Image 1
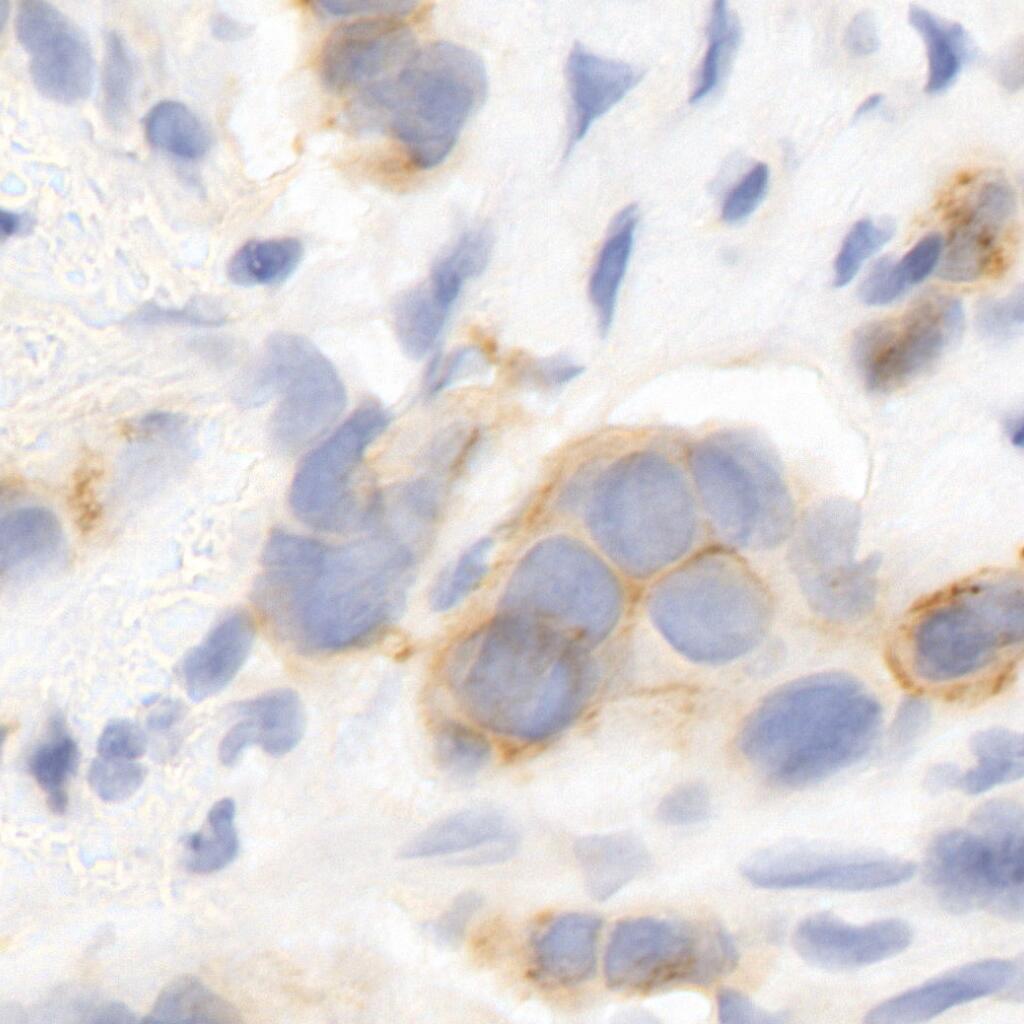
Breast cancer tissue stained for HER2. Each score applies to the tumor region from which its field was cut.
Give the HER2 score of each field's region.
The region scores 1+, which is negative.
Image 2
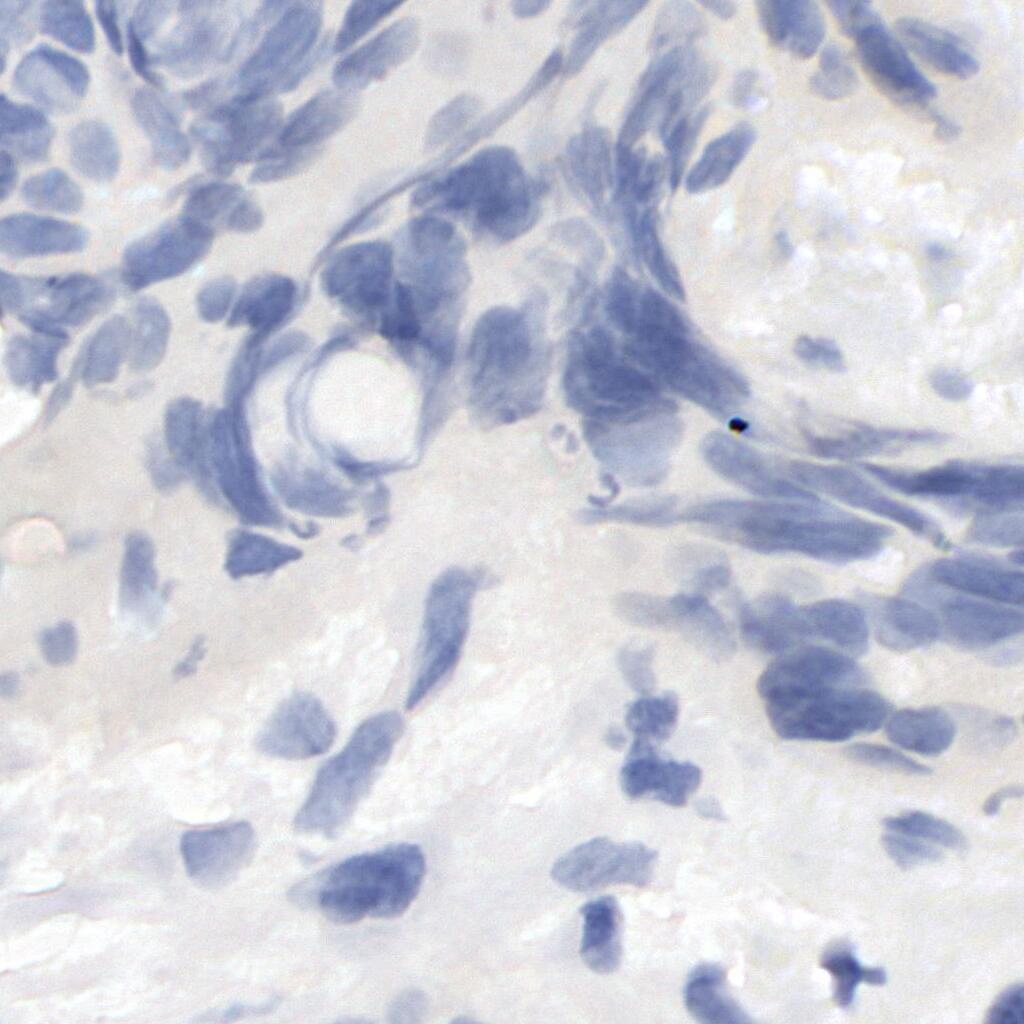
The region is negative for HER2 by immunohistochemistry (score 0).
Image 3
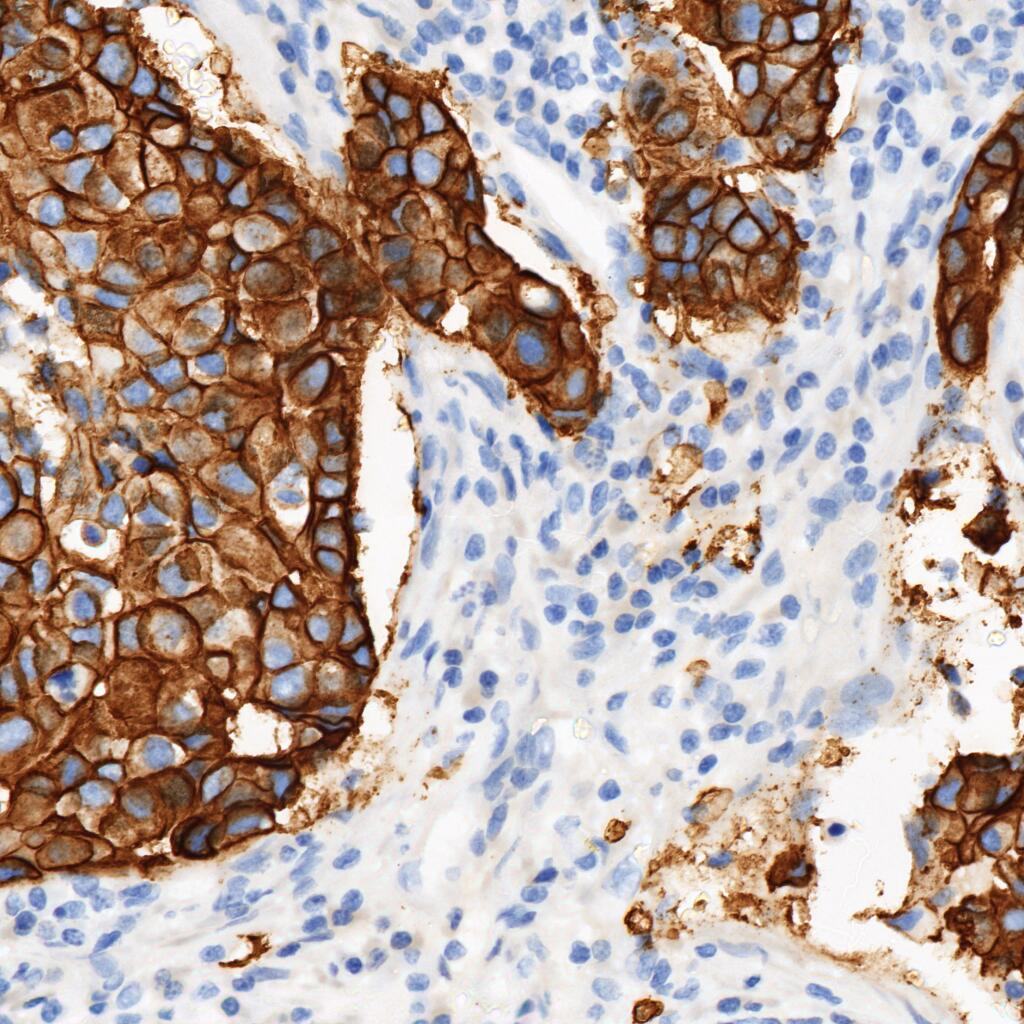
IHC score of the tumor region: 3+ (positive).
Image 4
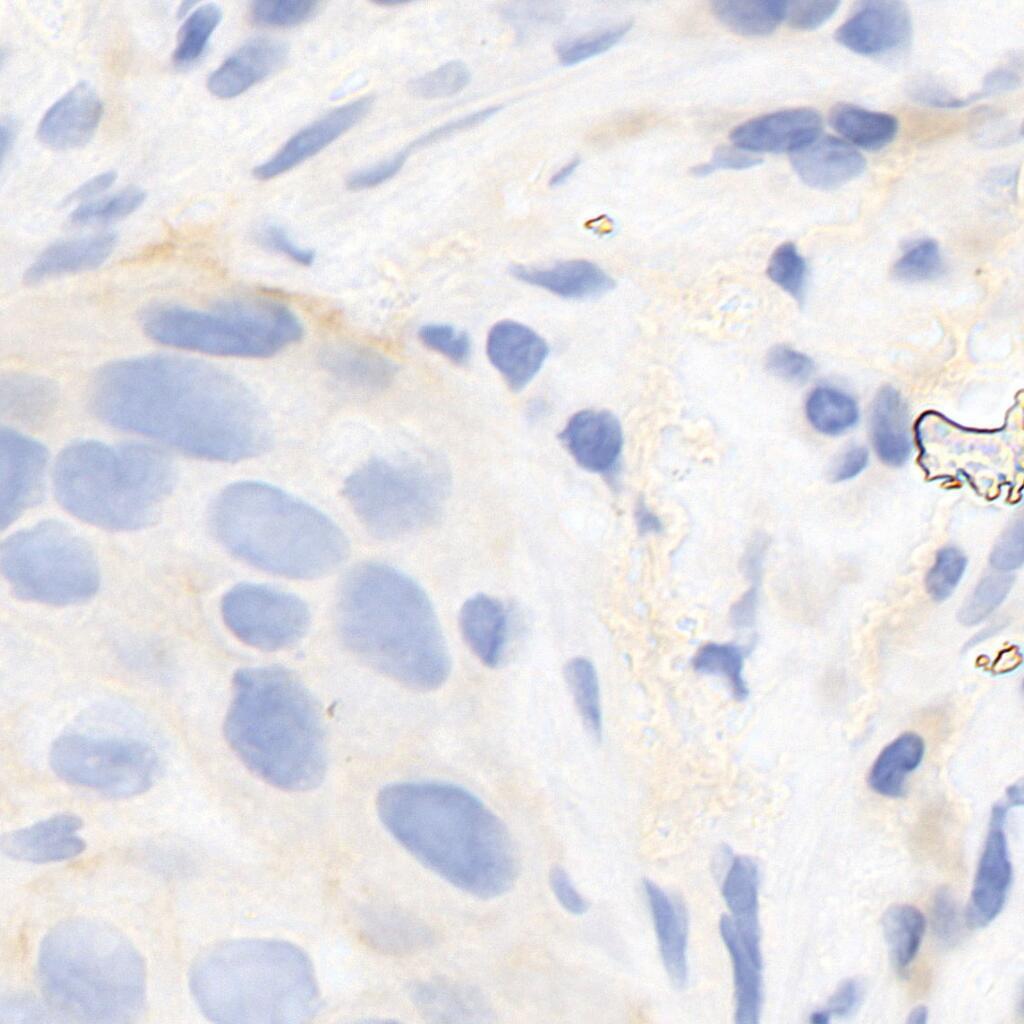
The region scores 0, which is negative.